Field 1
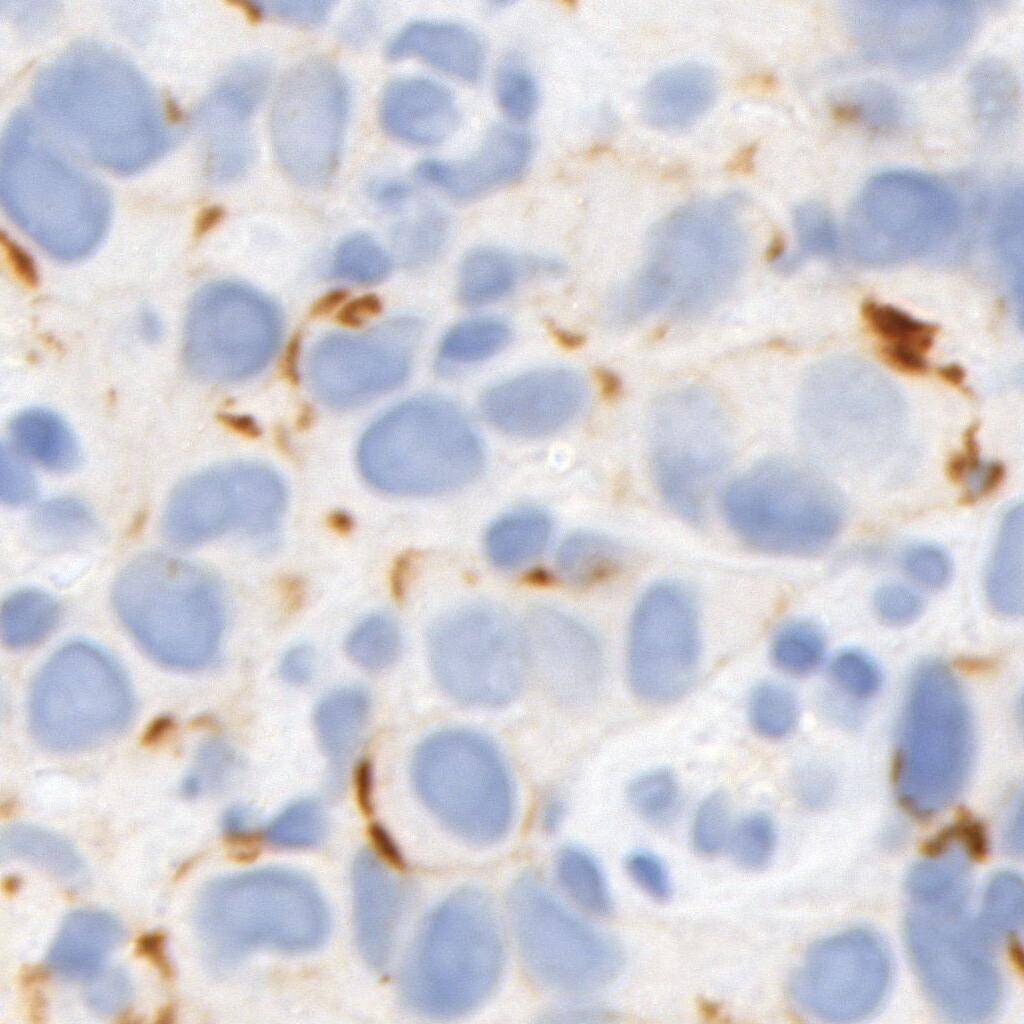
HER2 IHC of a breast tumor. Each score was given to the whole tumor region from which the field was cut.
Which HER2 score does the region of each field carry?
The region scores 1+, a score defined as faint or weak, incomplete membrane staining. The result is negative.
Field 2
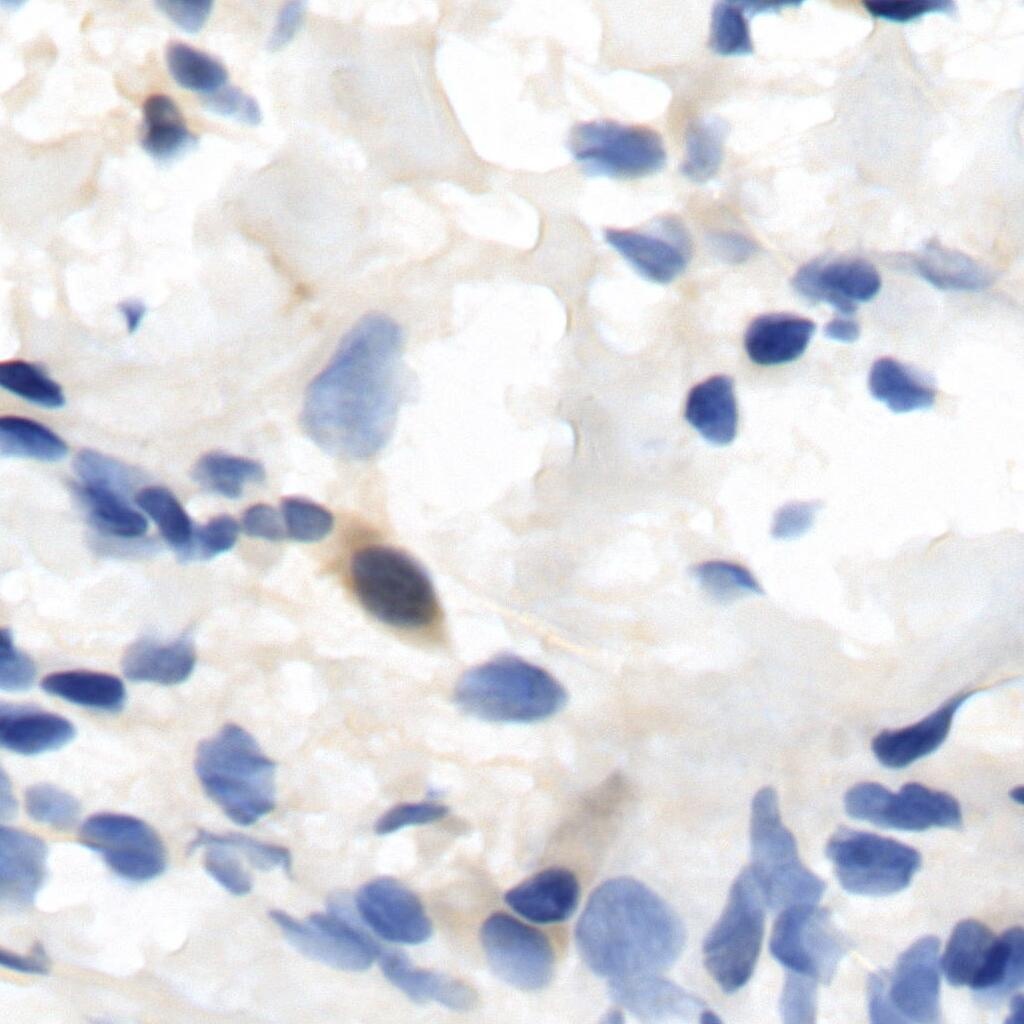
IHC score of the tumor region: 0 (negative).
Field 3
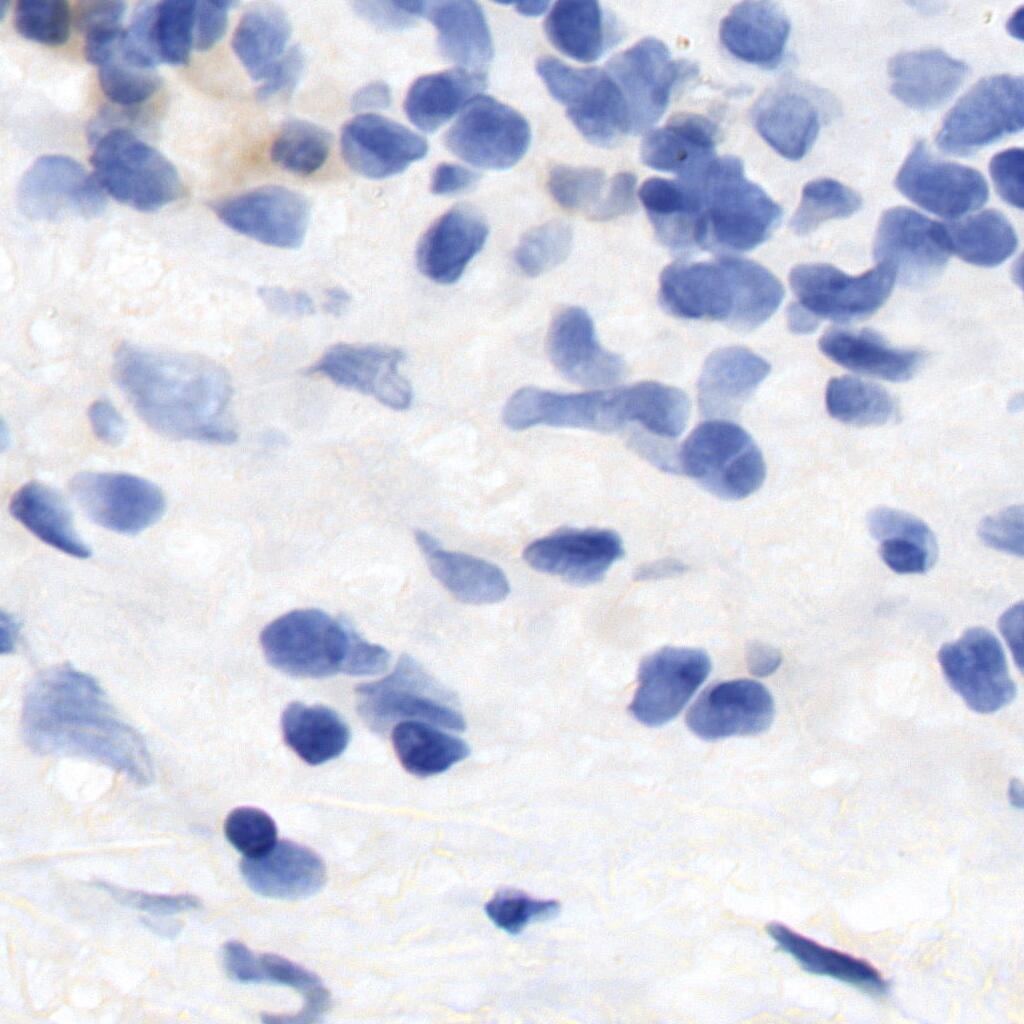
Region's HER2 IHC score: 0 (negative).
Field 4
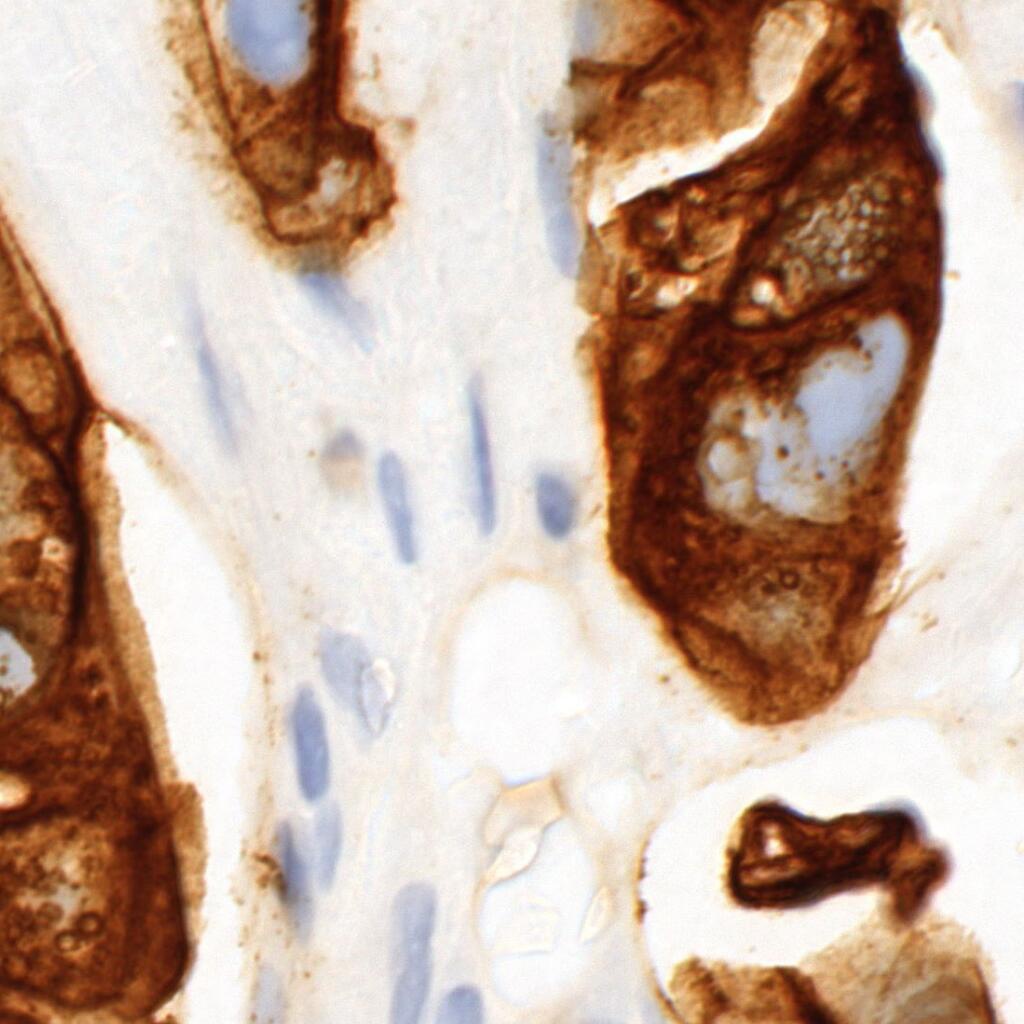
Region's HER2 IHC score: 3+ (positive).